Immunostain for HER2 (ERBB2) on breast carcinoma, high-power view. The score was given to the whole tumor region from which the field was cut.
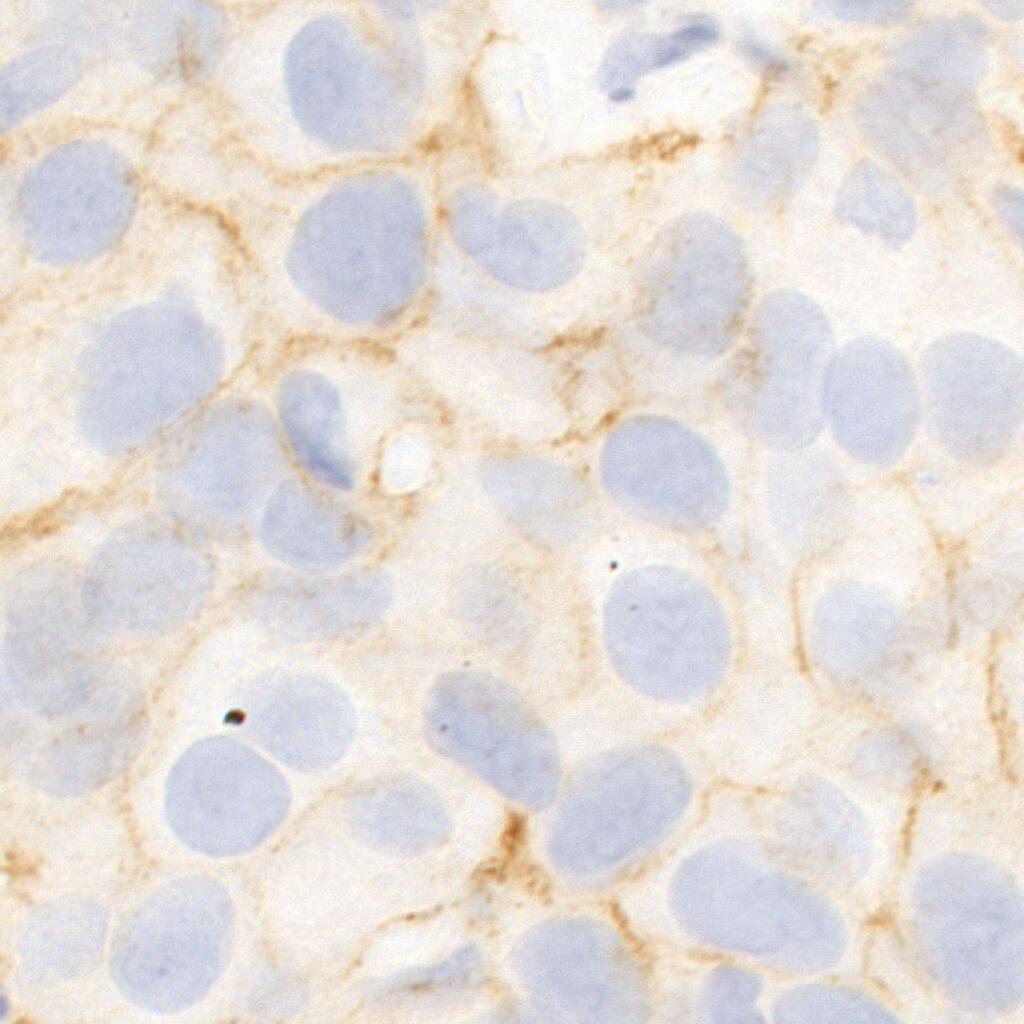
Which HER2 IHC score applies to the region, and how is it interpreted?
Region's HER2 IHC score: 1+, negative. This score means faint or weak, incomplete membrane staining.